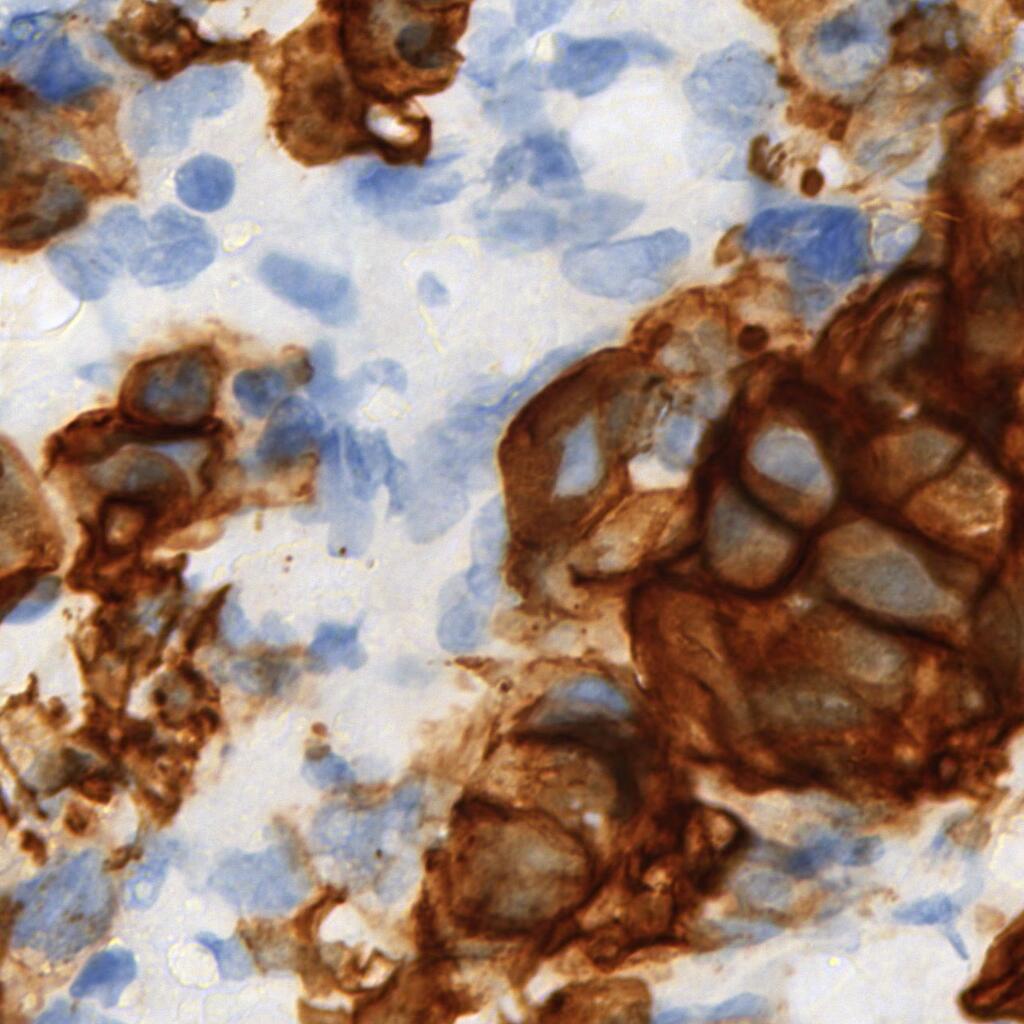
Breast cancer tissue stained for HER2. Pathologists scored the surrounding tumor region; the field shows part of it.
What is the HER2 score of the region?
IHC score of the tumor region: 3+, positive.